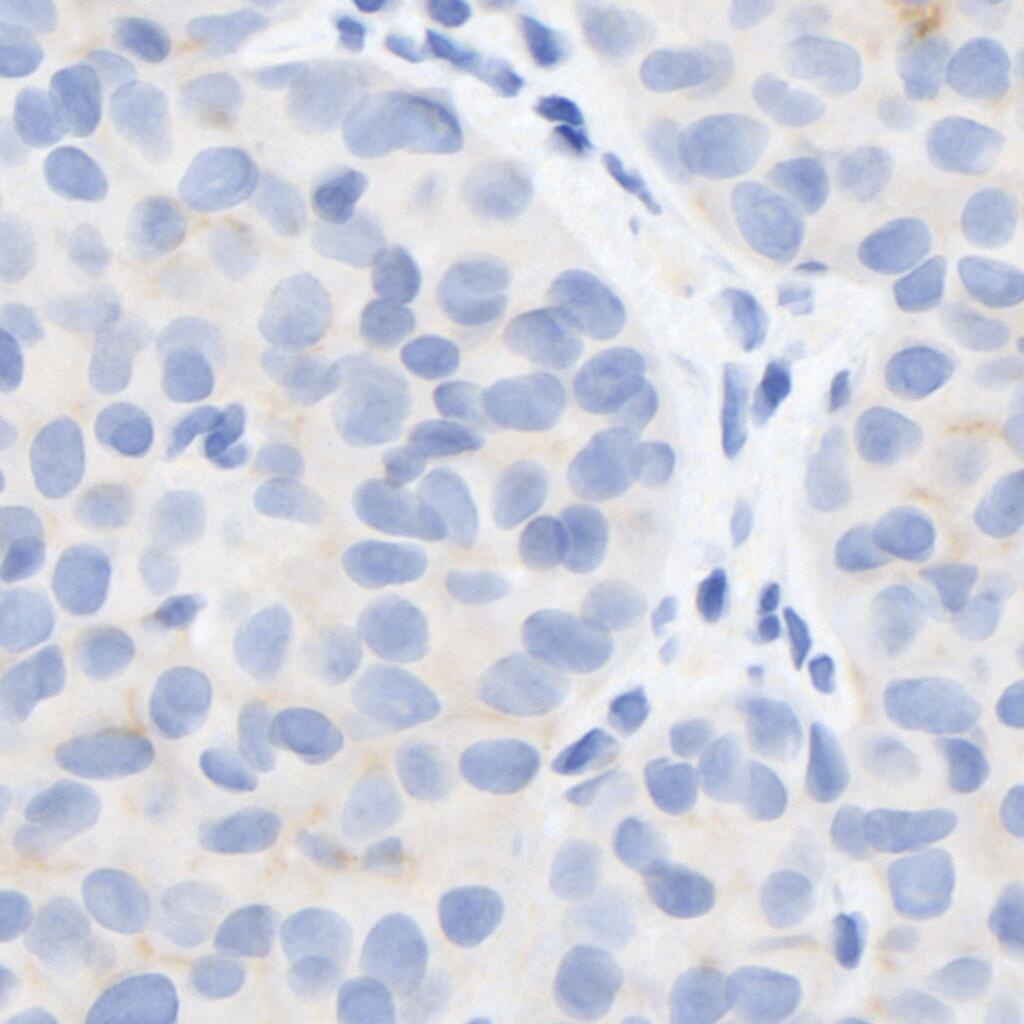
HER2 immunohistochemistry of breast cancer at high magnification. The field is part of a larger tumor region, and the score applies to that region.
IHC score of the tumor region: 0
Interpretation: negative